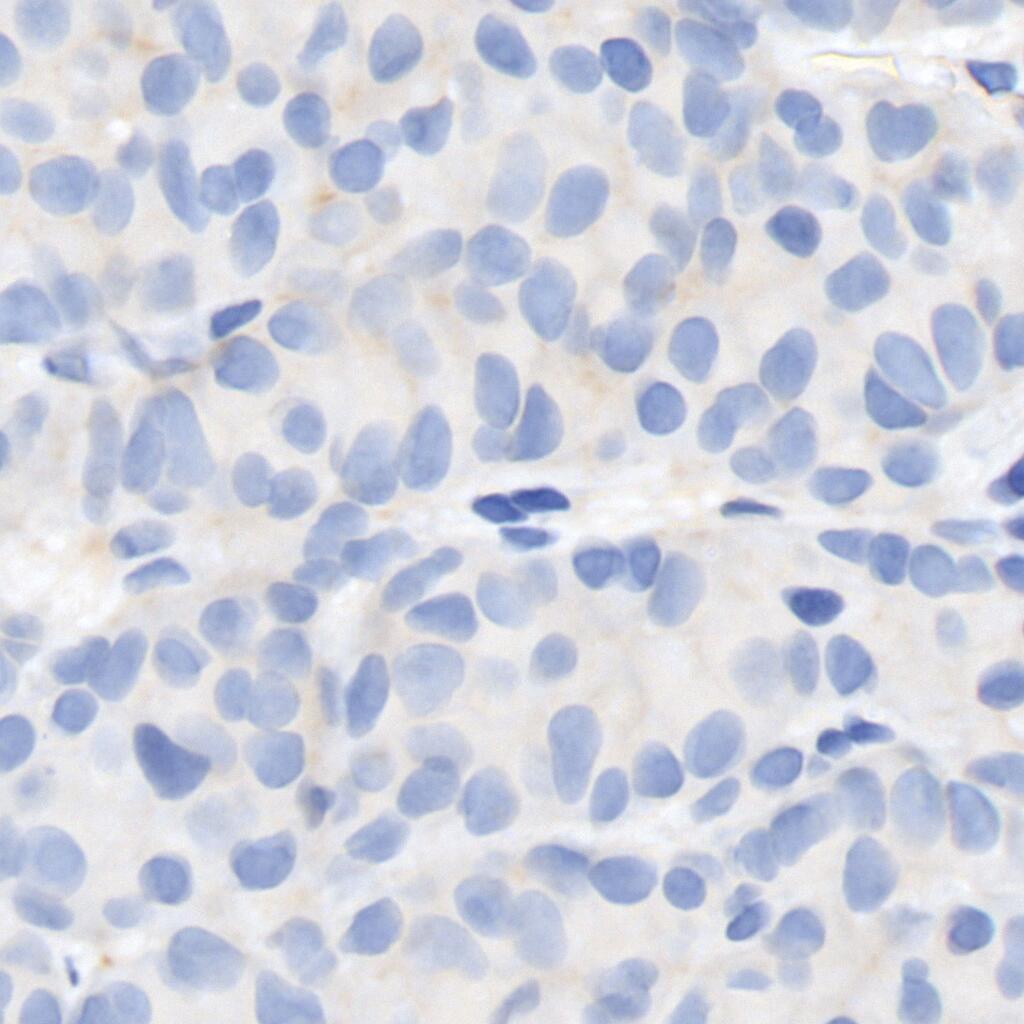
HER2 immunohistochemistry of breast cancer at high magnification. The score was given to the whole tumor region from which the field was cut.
Region's HER2 IHC score: 0
Interpretation: negative